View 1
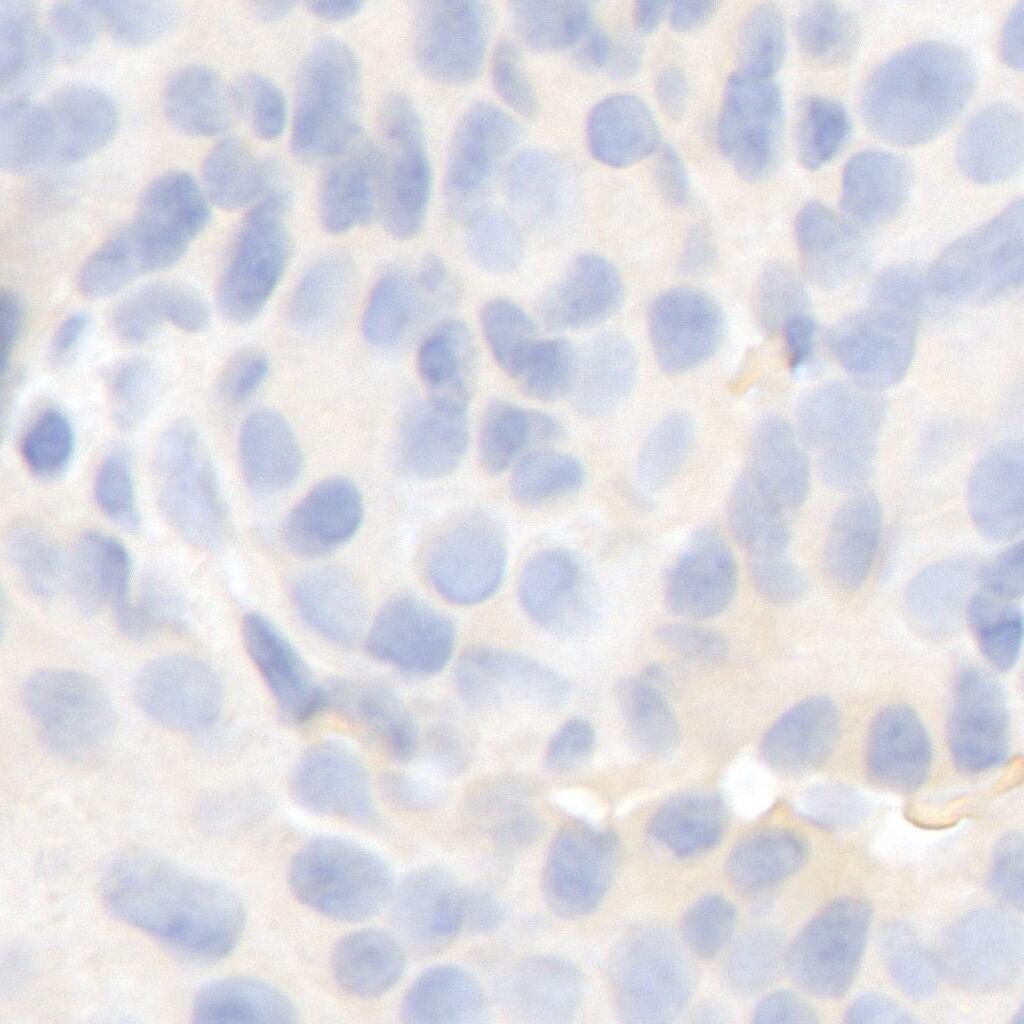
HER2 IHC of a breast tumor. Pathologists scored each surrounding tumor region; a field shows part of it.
{"region_her2_ihc_score": "0", "interpretation": "negative"}
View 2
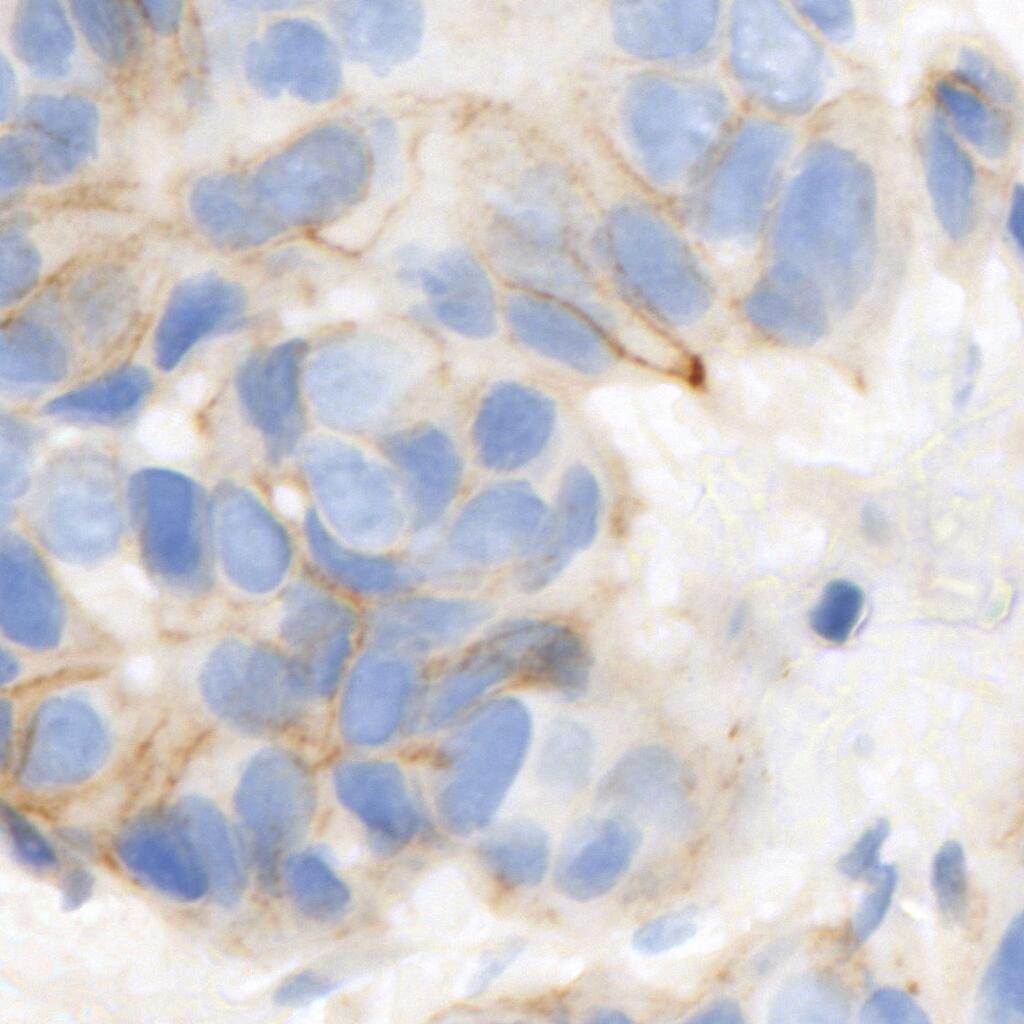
{"region_her2_score": "1+", "interpretation": "negative"}
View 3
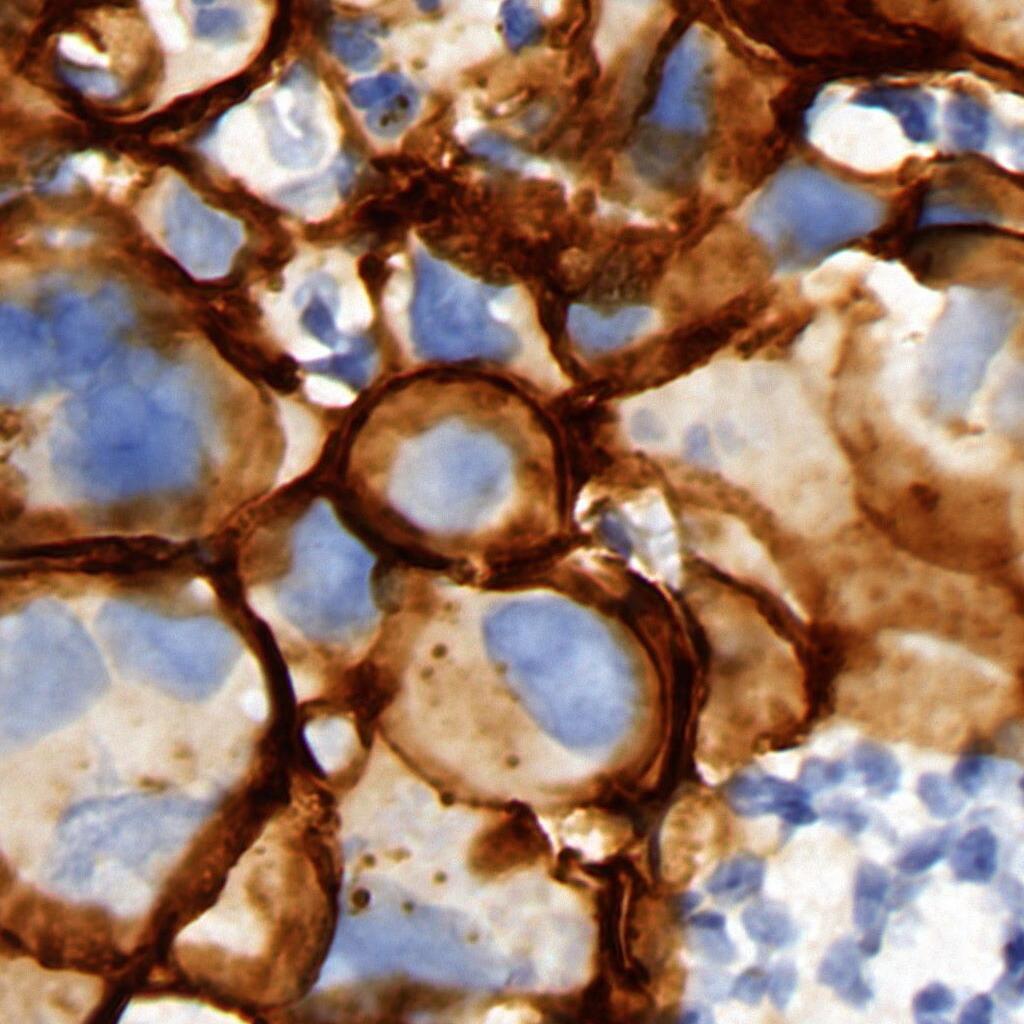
{"region_her2_score": "3+", "interpretation": "positive"}